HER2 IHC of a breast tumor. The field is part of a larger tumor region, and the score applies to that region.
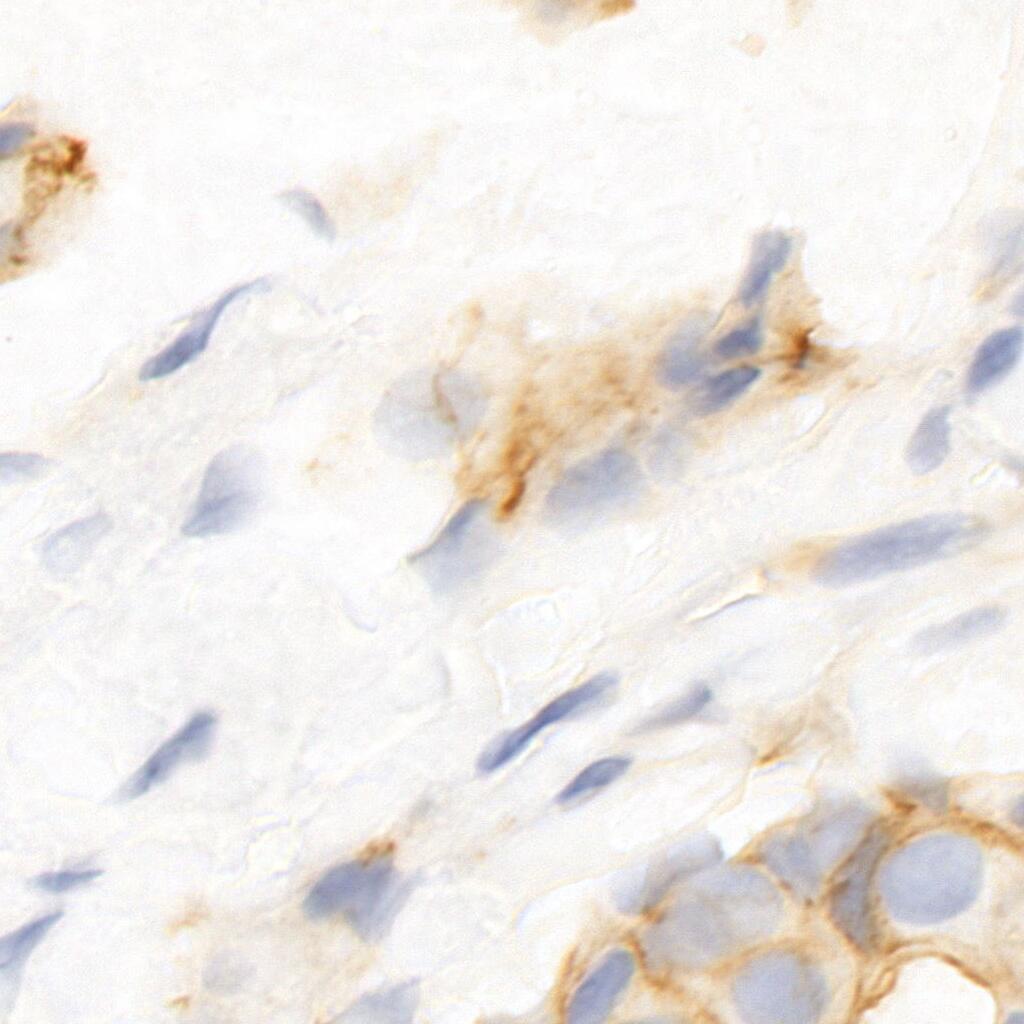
HER2 score of the region: 1+, negative. A patient's HER2 score is read over the whole tumor, not one field.